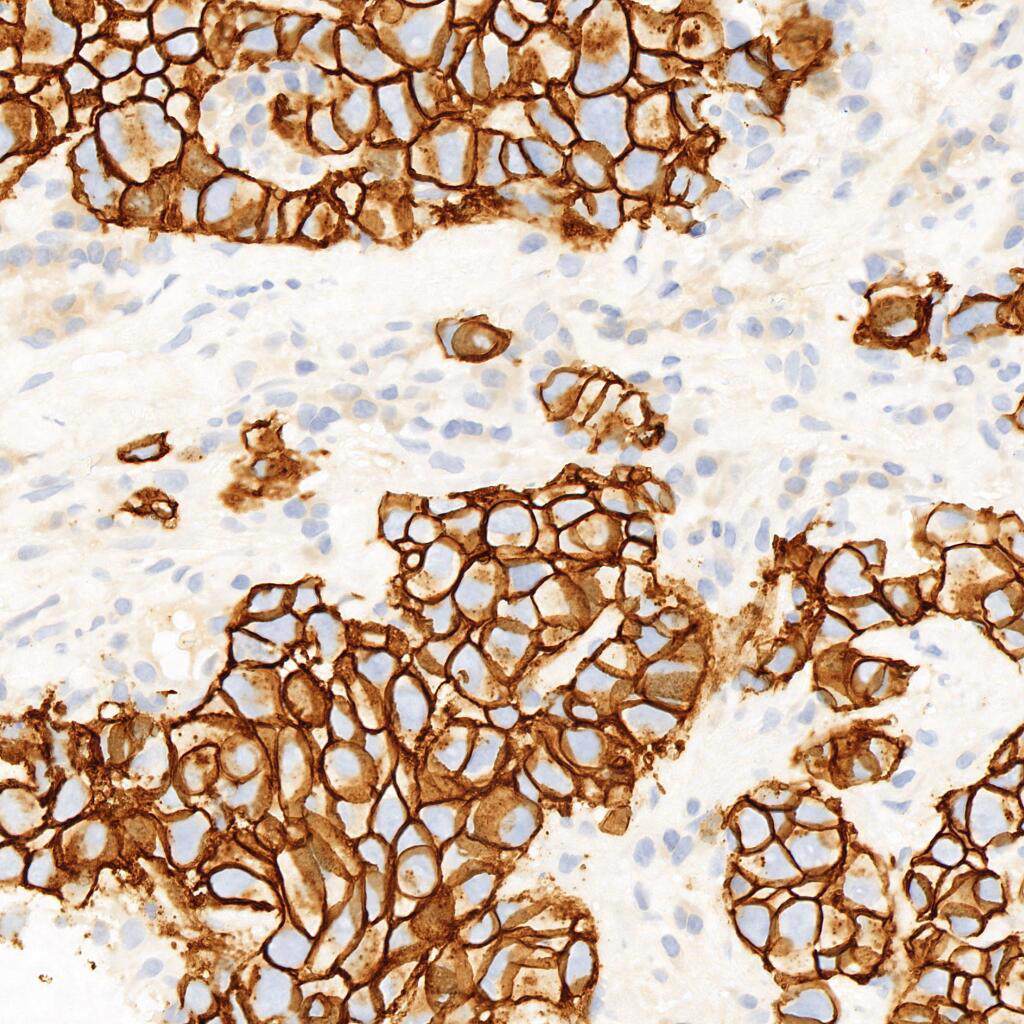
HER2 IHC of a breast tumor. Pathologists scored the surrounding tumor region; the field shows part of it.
Region's HER2 IHC score: 3+
Interpretation: positive